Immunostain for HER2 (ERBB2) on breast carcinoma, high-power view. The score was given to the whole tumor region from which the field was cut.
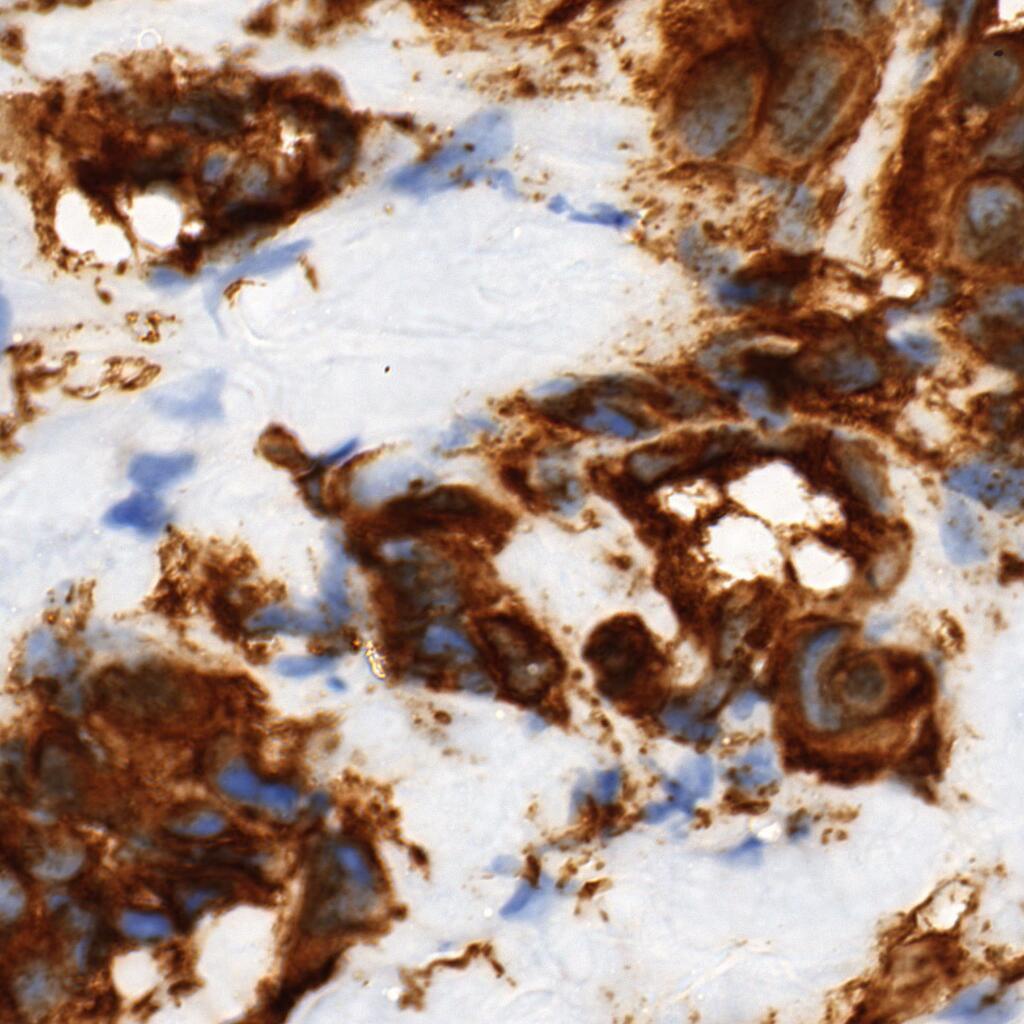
Region's HER2 IHC score: 3+
Interpretation: positive